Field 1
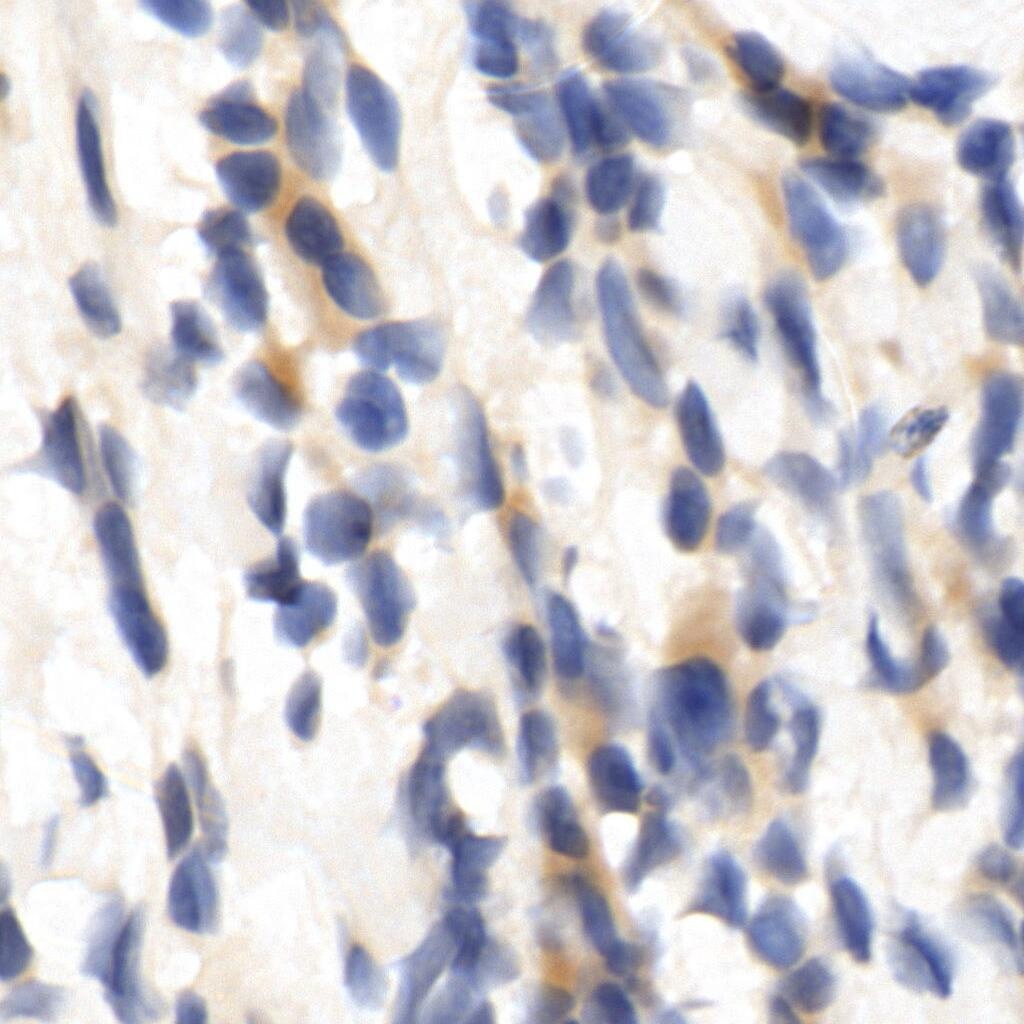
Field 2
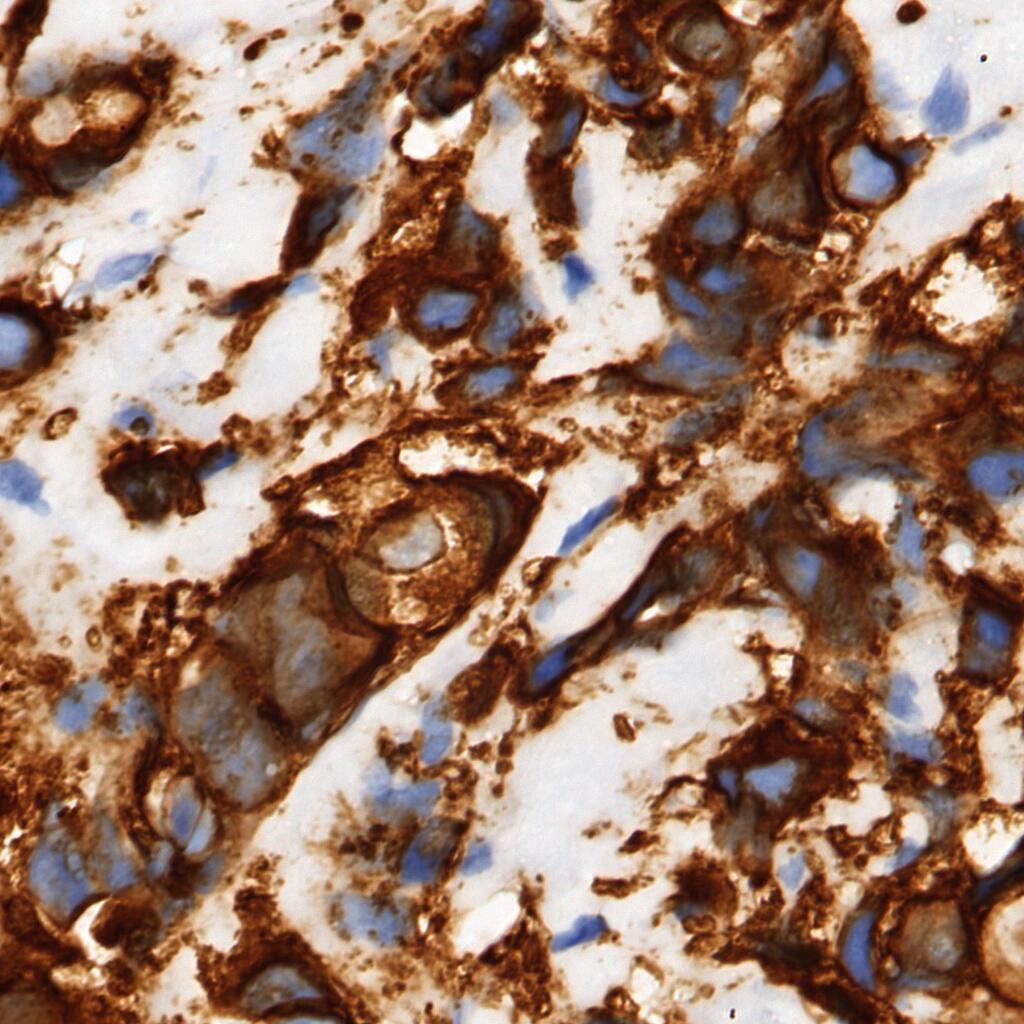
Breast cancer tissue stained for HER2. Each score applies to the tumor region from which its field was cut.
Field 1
The region scores 0, which is negative. A patient's HER2 score is read over the whole tumor, not one field.
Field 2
The region scores 3+, a score defined as intense, complete circumferential membrane staining in over 10% of tumor cells. The result is positive.